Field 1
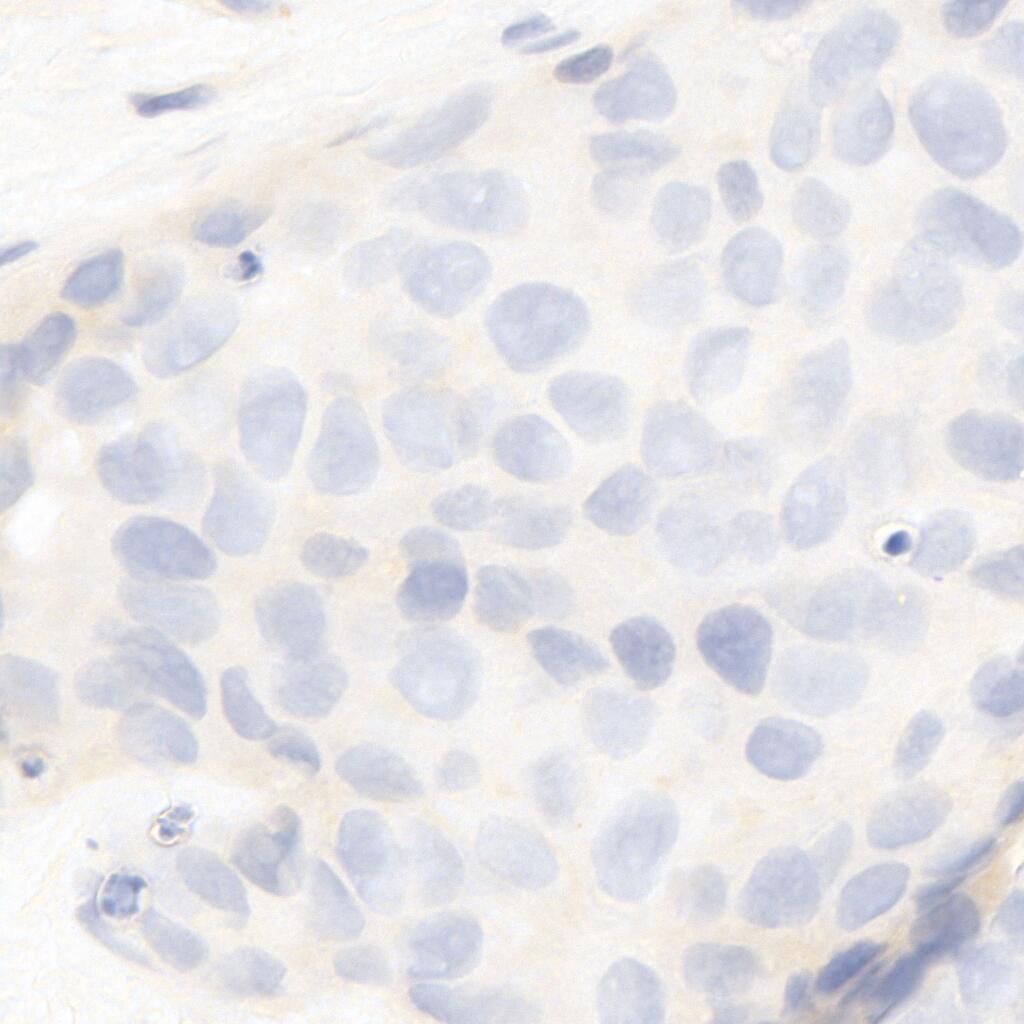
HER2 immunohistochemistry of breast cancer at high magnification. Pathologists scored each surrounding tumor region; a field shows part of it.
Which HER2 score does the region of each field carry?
The region is negative for HER2 by immunohistochemistry (score 0).
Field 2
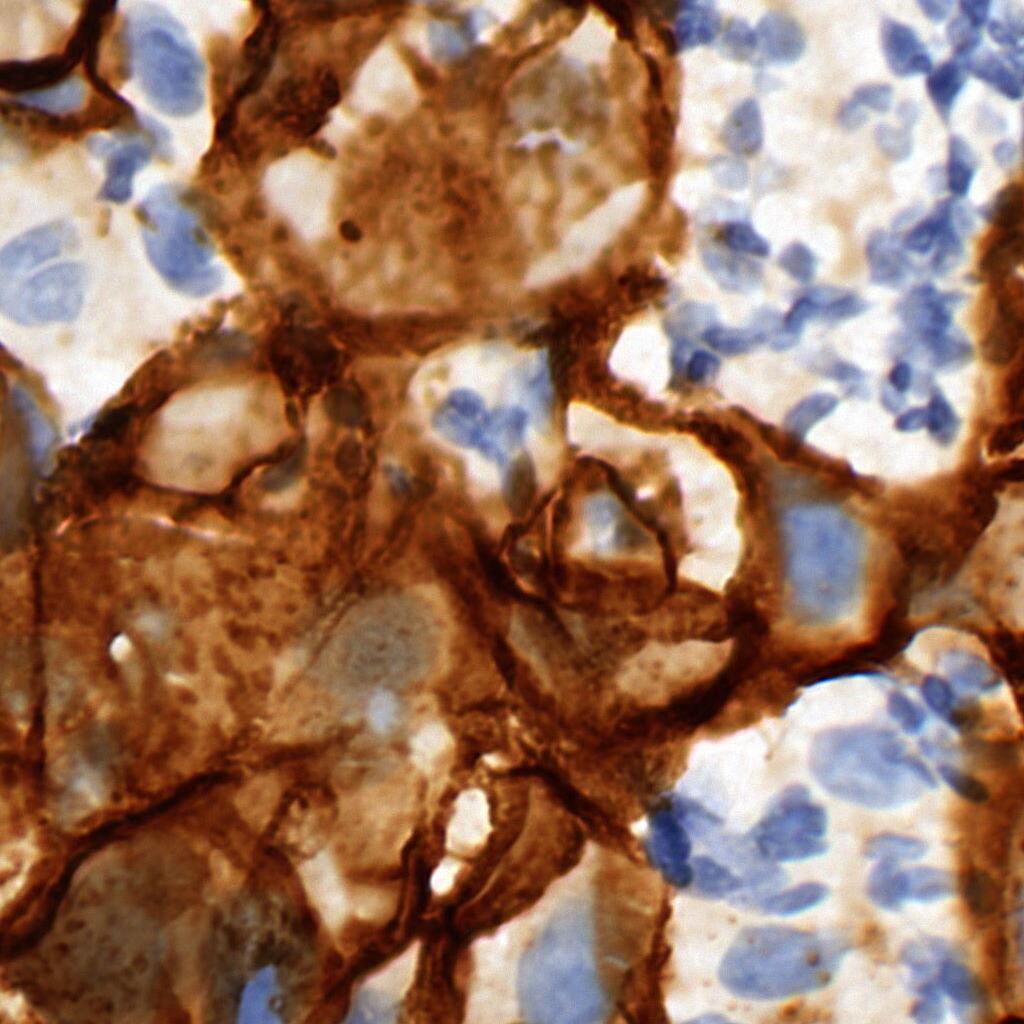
IHC score of the tumor region: 3+ (positive).